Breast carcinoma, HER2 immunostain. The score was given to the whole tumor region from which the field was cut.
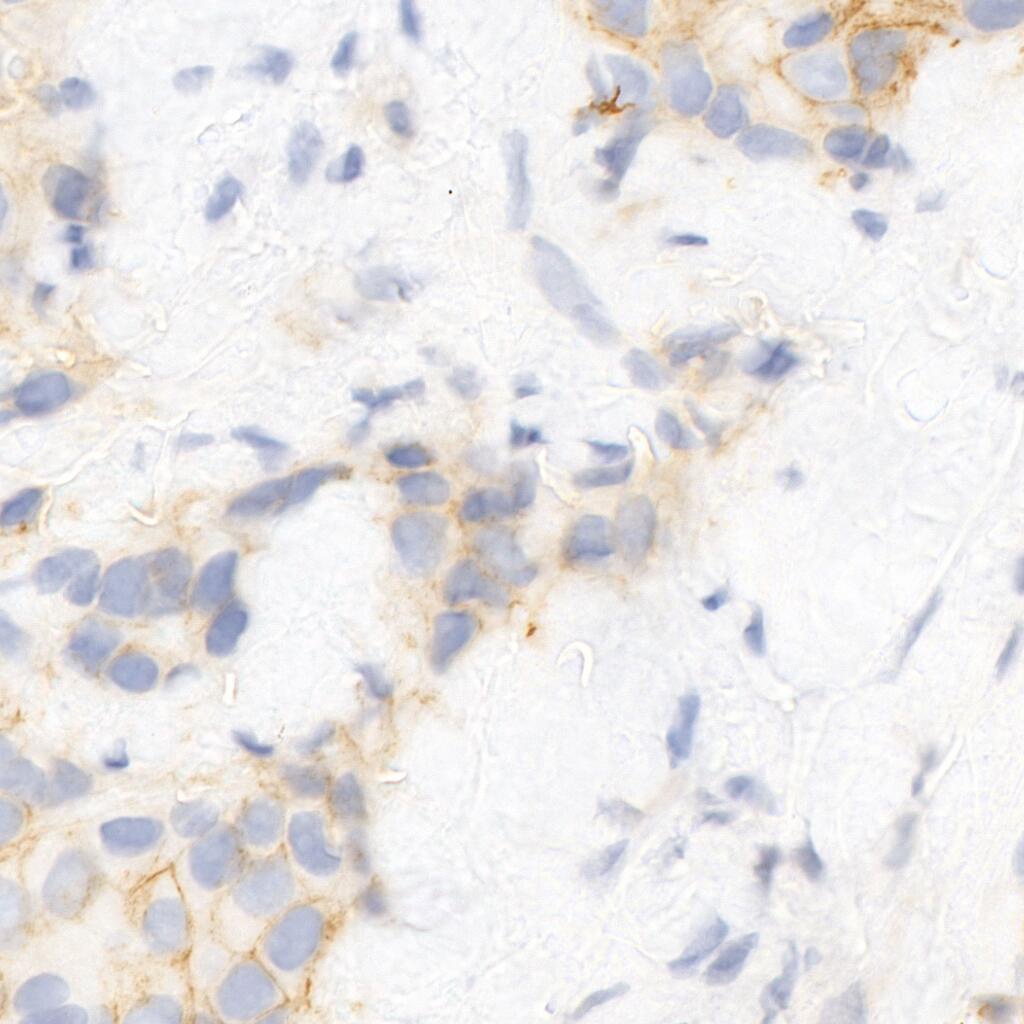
IHC score of the tumor region: 1+
Interpretation: negative